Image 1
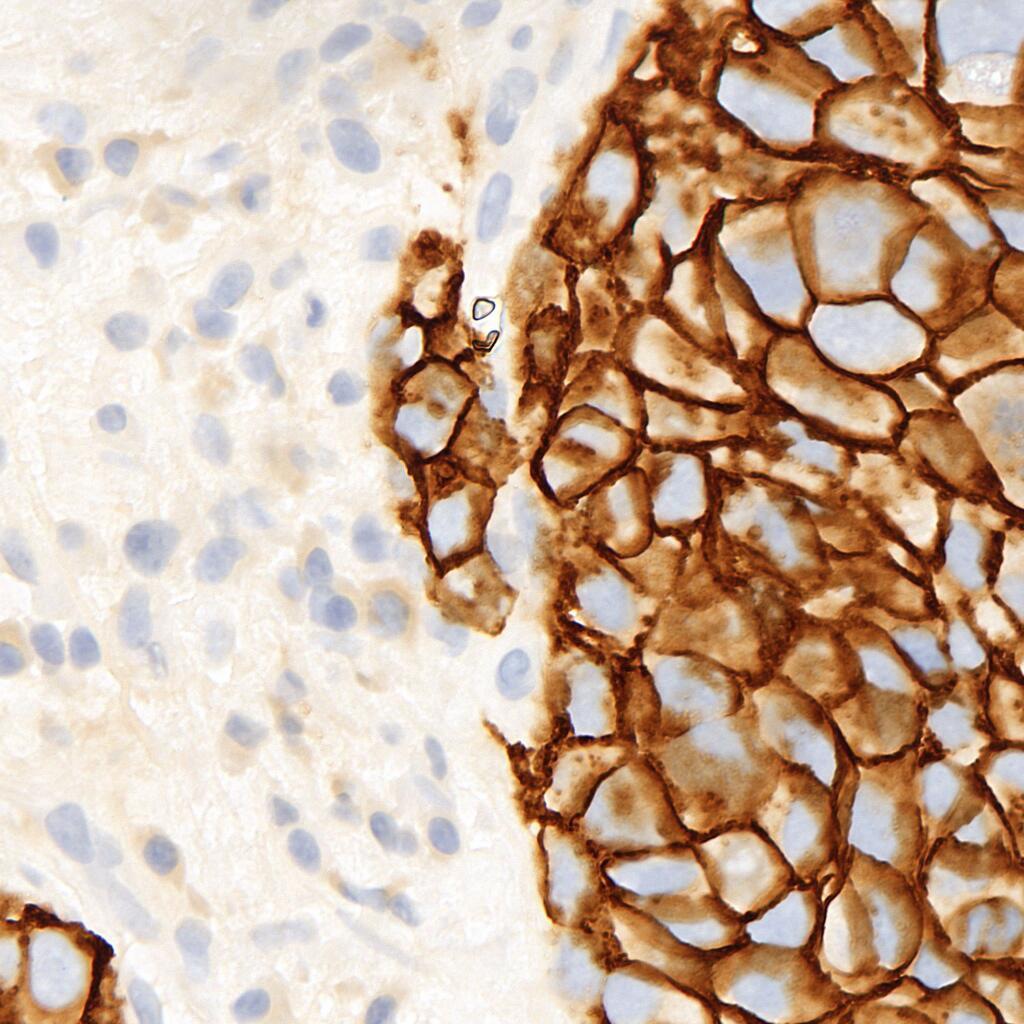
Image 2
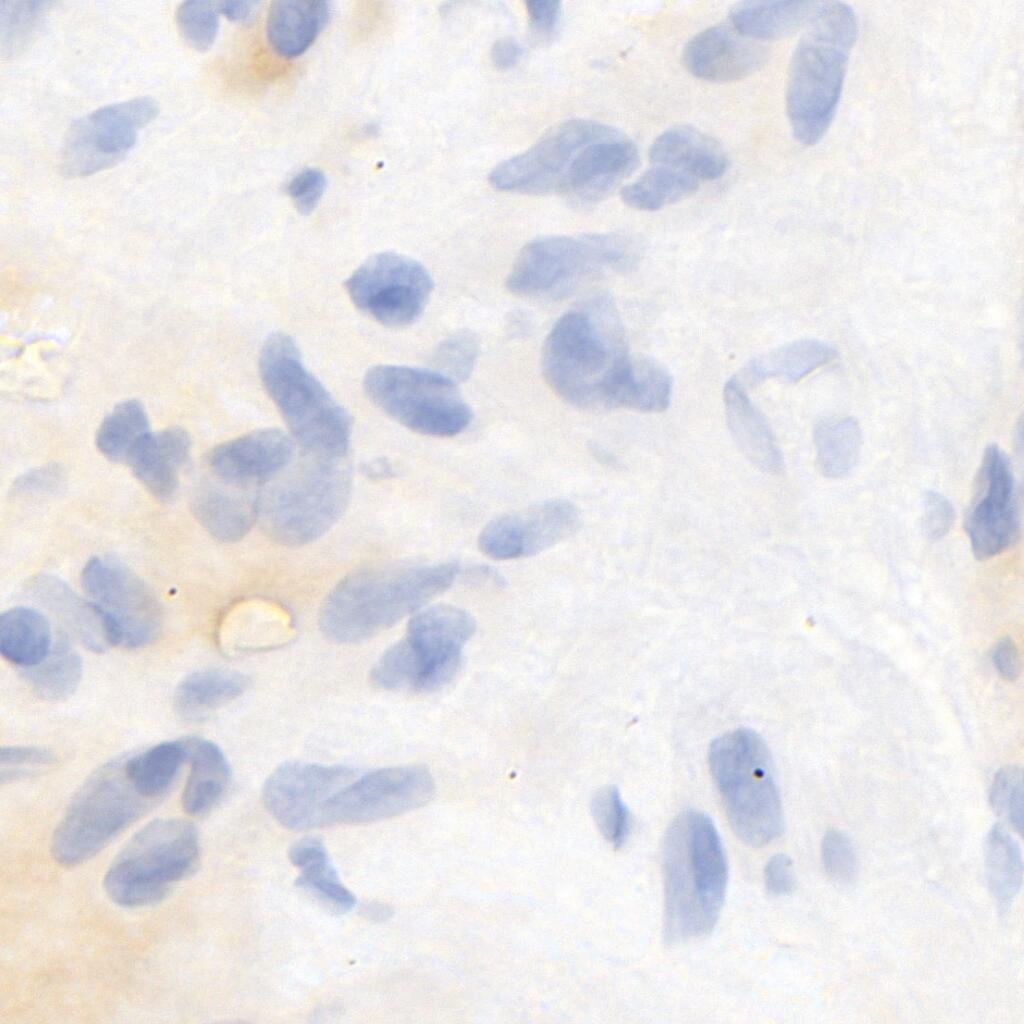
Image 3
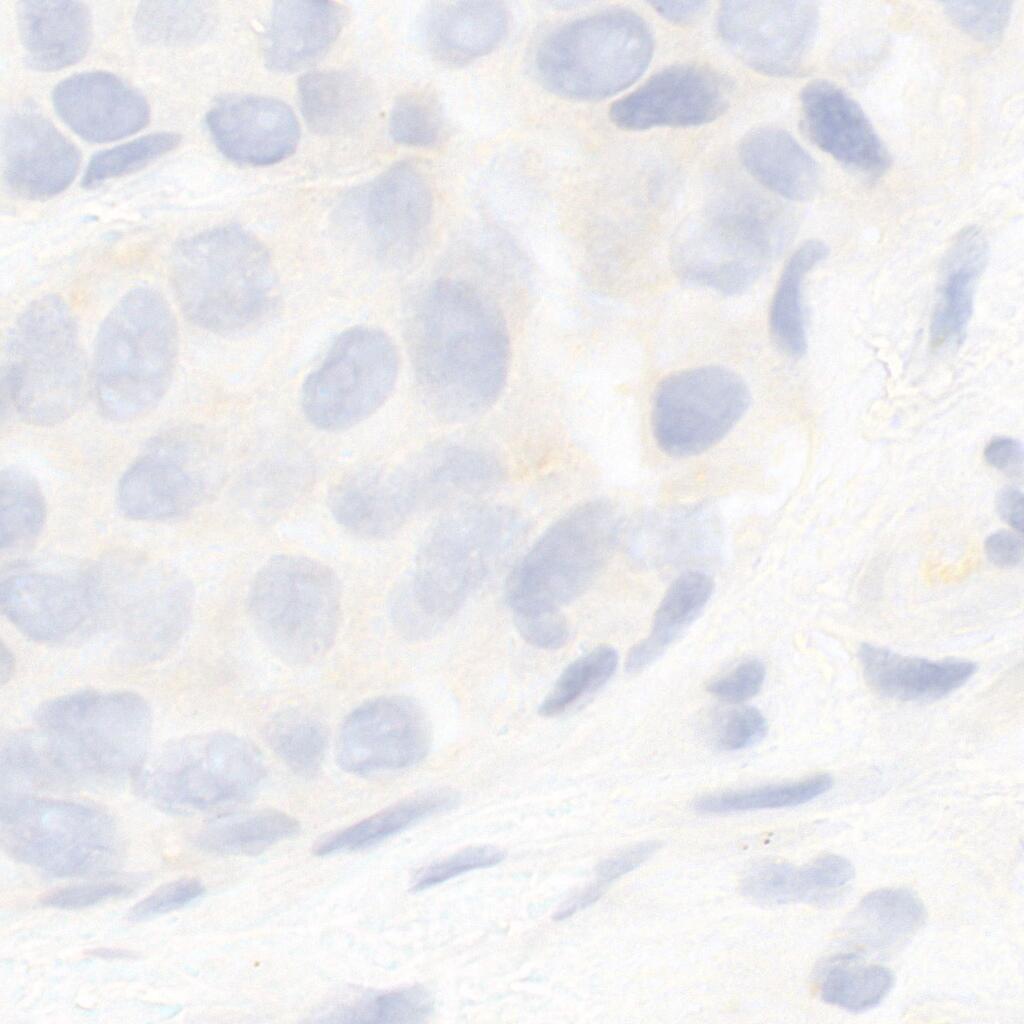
Immunostain for HER2 (ERBB2) on breast carcinoma, high-power view.
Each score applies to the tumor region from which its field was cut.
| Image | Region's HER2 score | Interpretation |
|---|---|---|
| 1 | 3+ | positive |
| 2 | 0 | negative |
| 3 | 0 | negative |